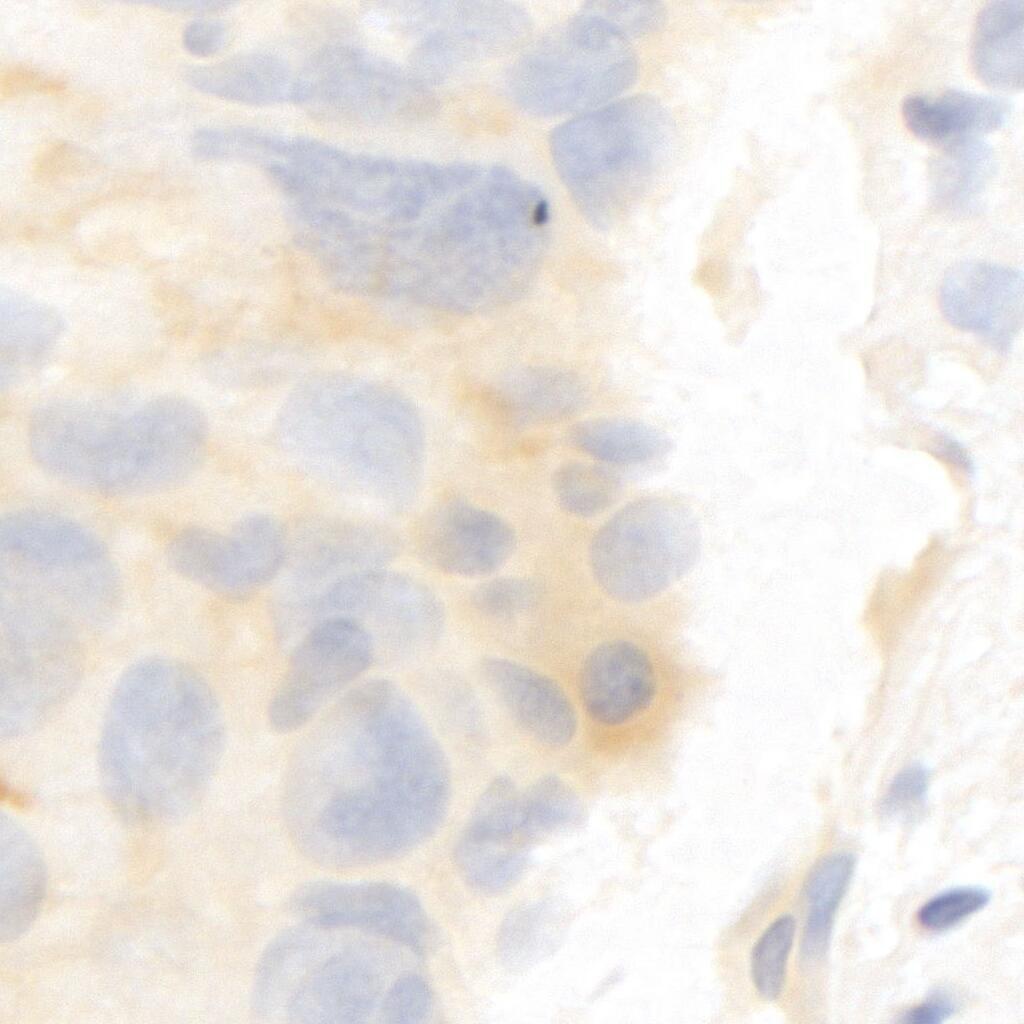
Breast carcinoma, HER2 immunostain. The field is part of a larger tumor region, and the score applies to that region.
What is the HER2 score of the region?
HER2 score of the region: 1+ (negative).